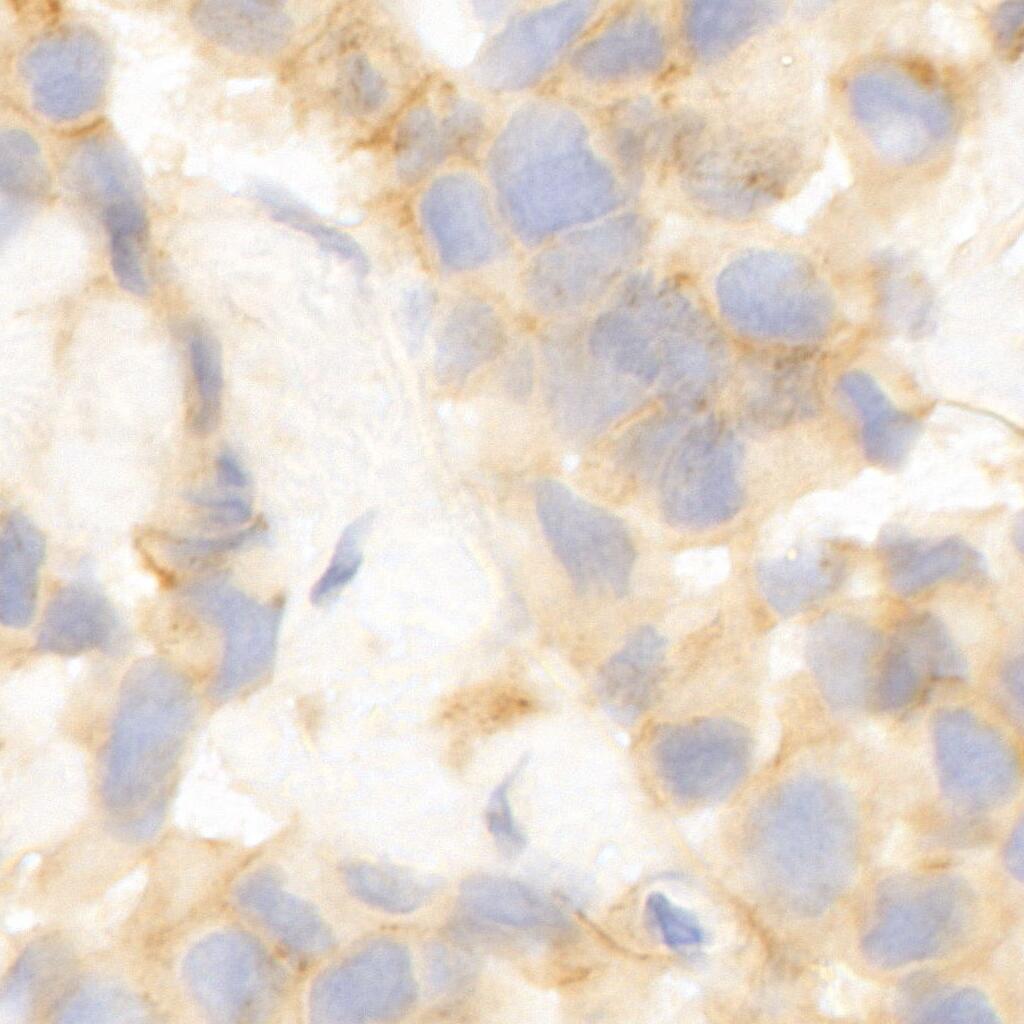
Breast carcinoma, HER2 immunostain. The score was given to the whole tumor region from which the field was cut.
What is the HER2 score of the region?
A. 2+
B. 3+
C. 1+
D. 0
C. 1+